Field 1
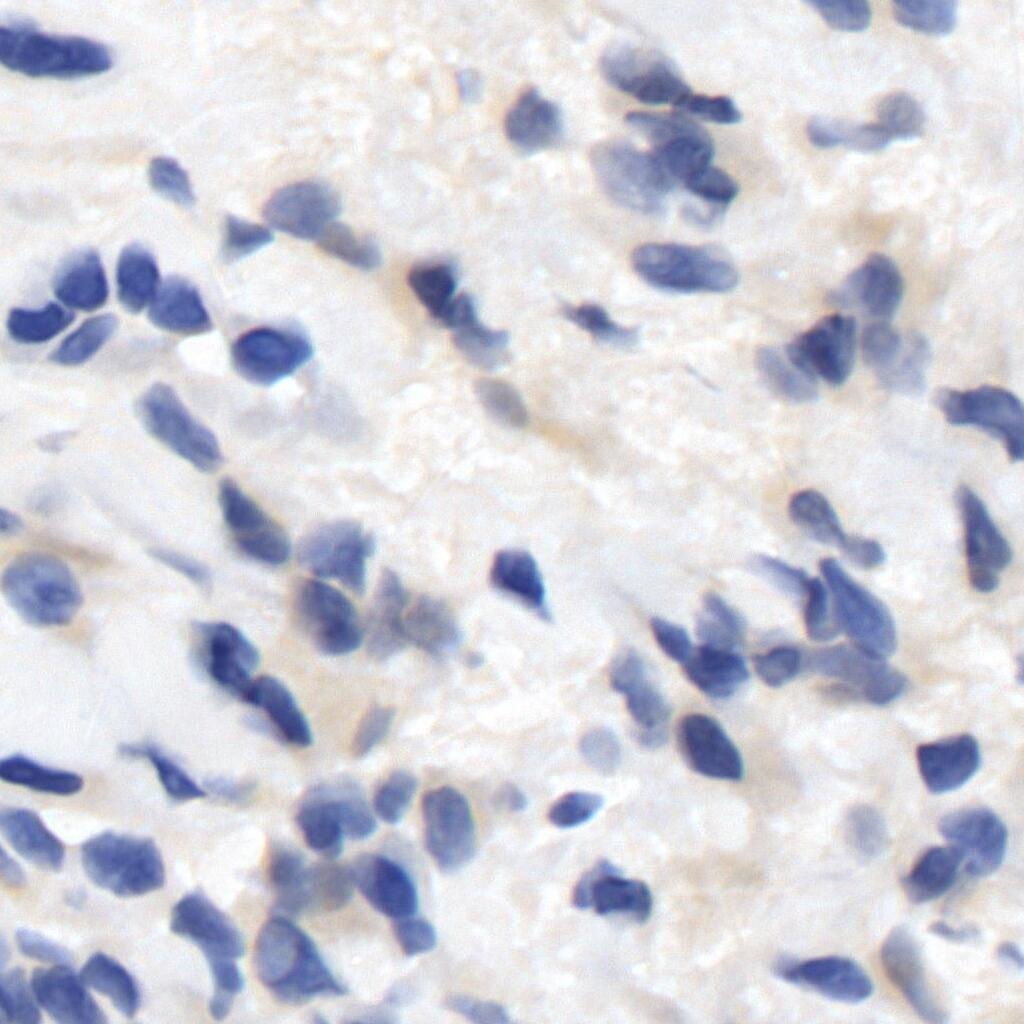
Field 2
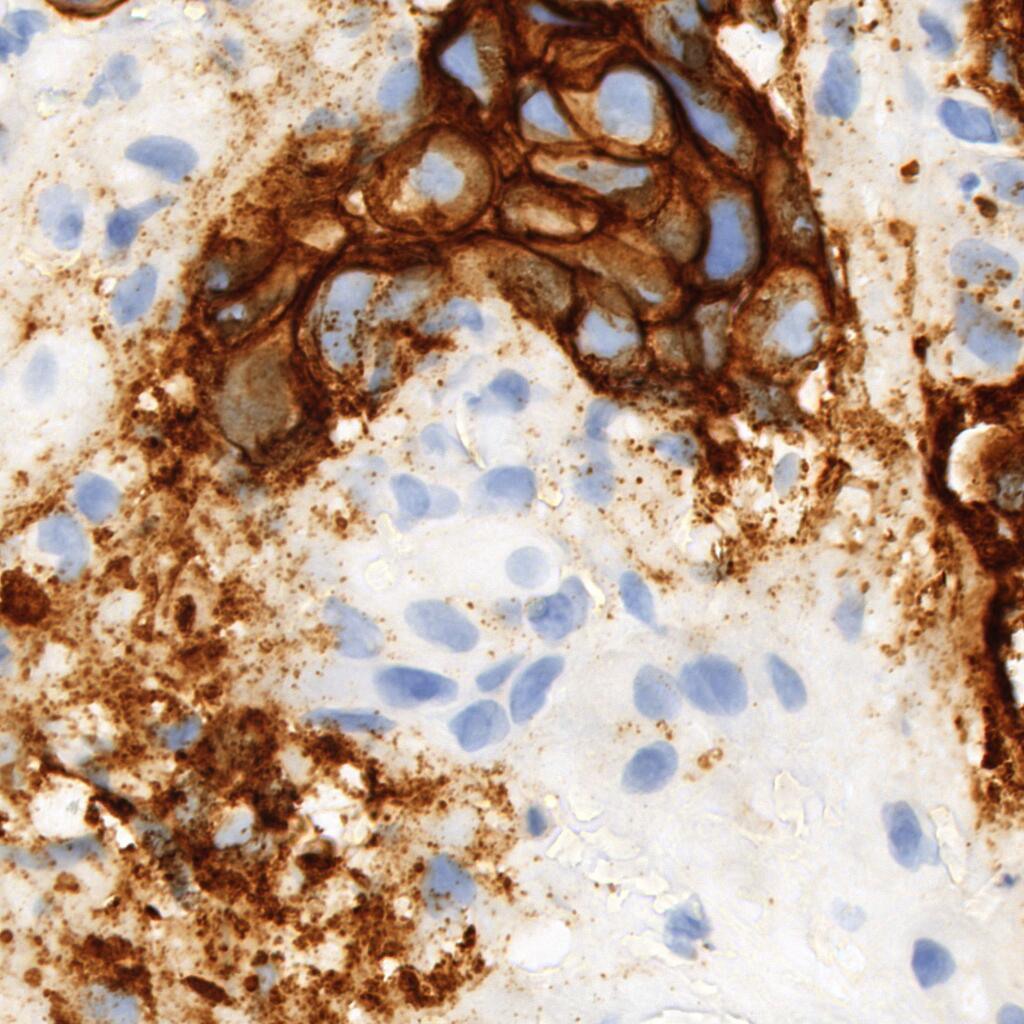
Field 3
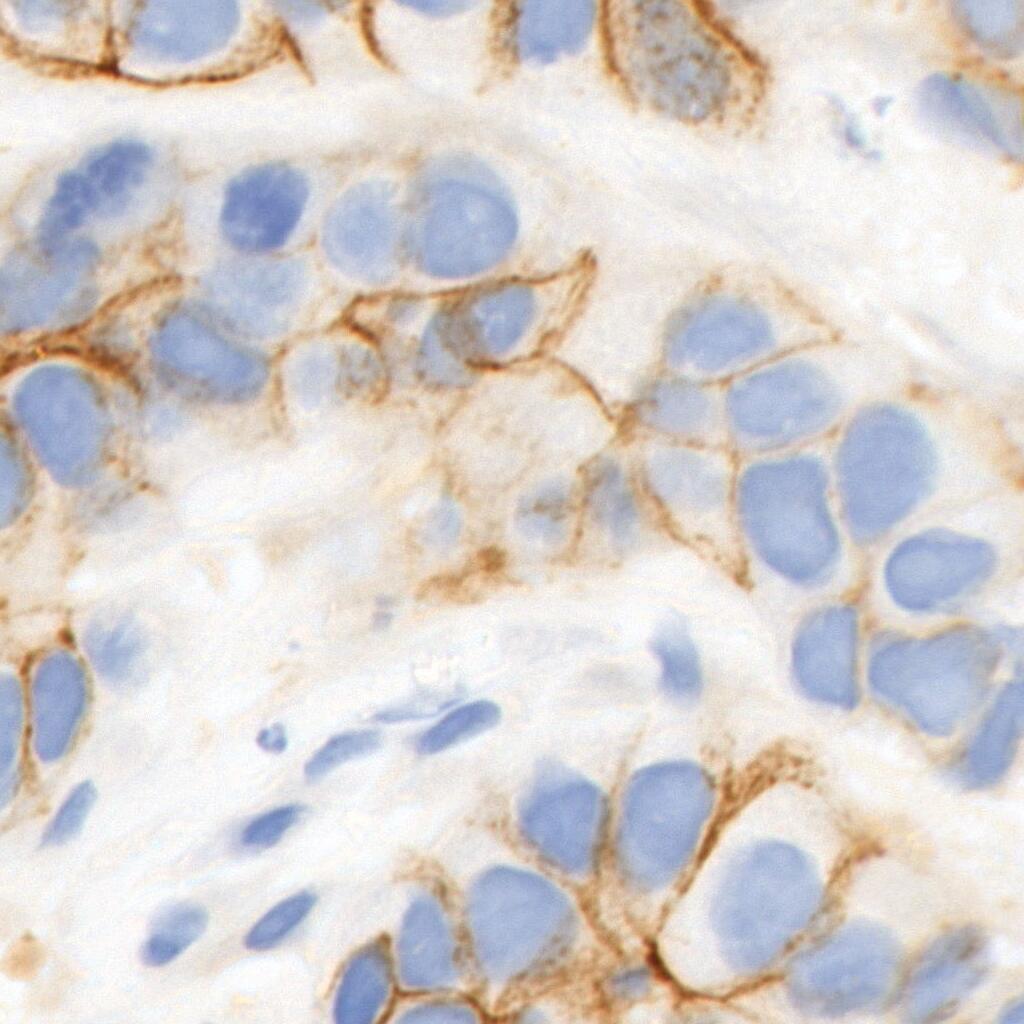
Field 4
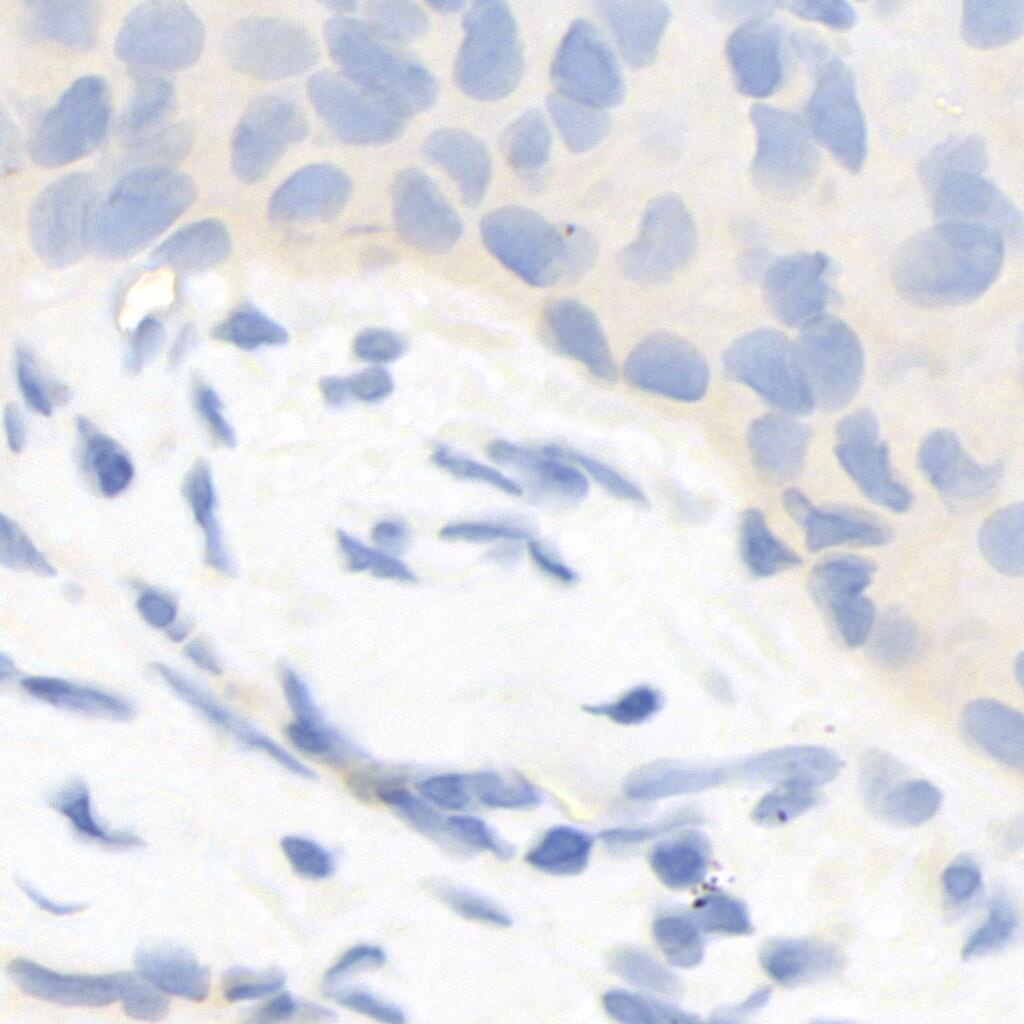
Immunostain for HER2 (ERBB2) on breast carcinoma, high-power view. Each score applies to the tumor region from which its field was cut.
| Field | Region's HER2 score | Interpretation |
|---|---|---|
| 1 | 0 | negative |
| 2 | 3+ | positive |
| 3 | 1+ | negative |
| 4 | 0 | negative |